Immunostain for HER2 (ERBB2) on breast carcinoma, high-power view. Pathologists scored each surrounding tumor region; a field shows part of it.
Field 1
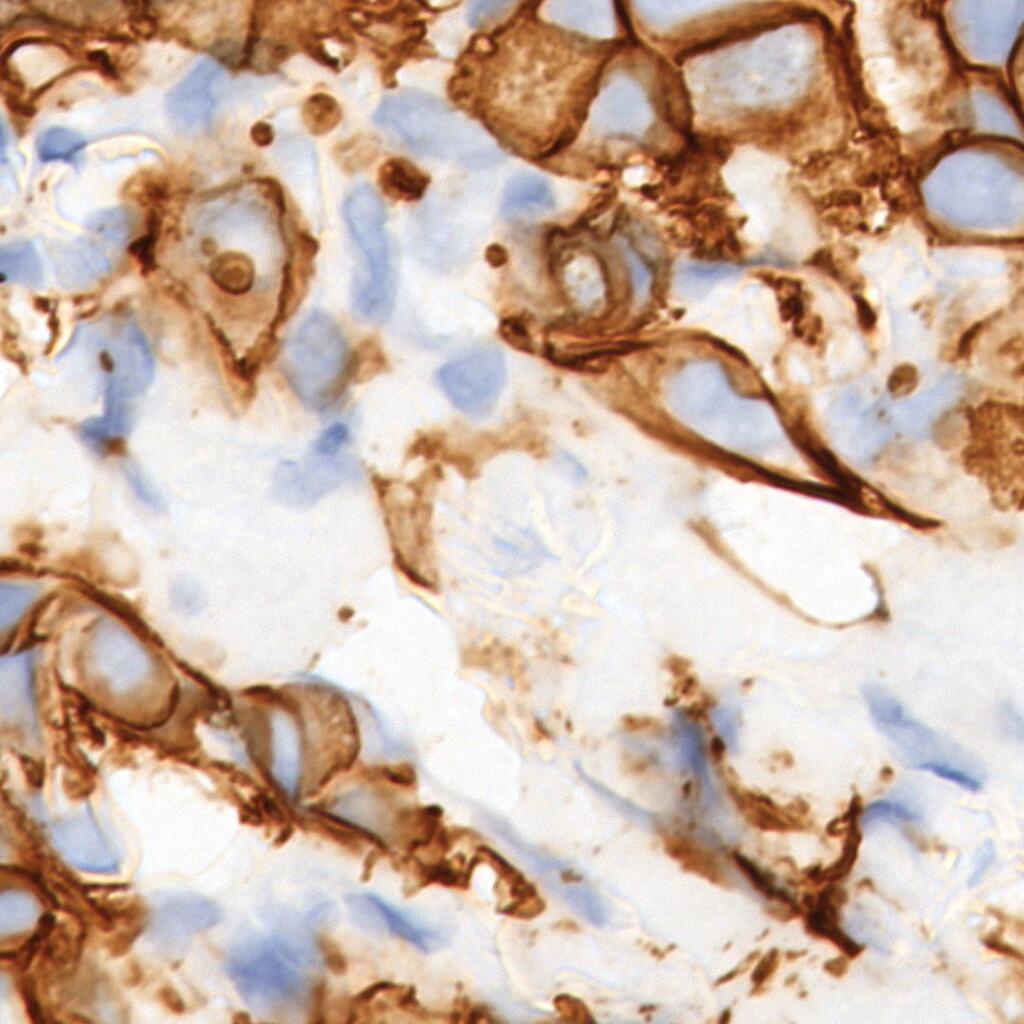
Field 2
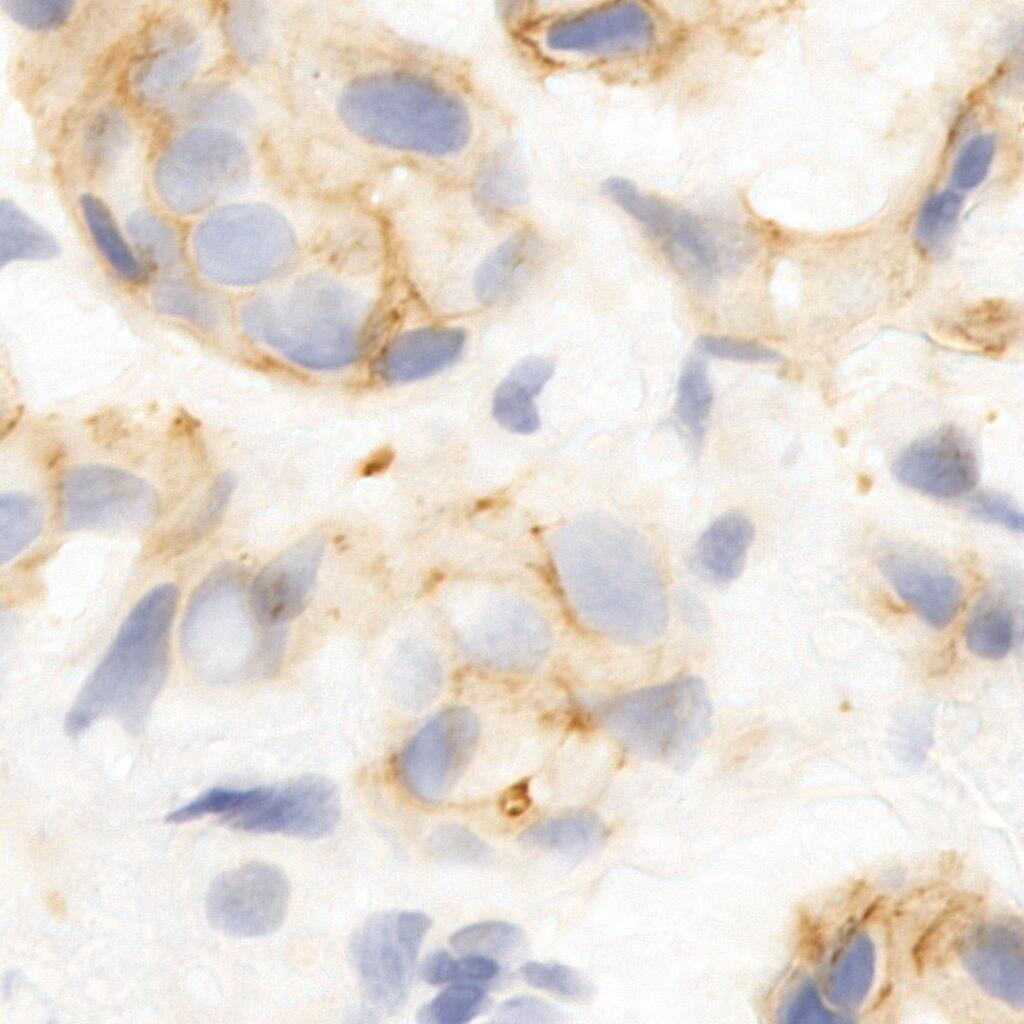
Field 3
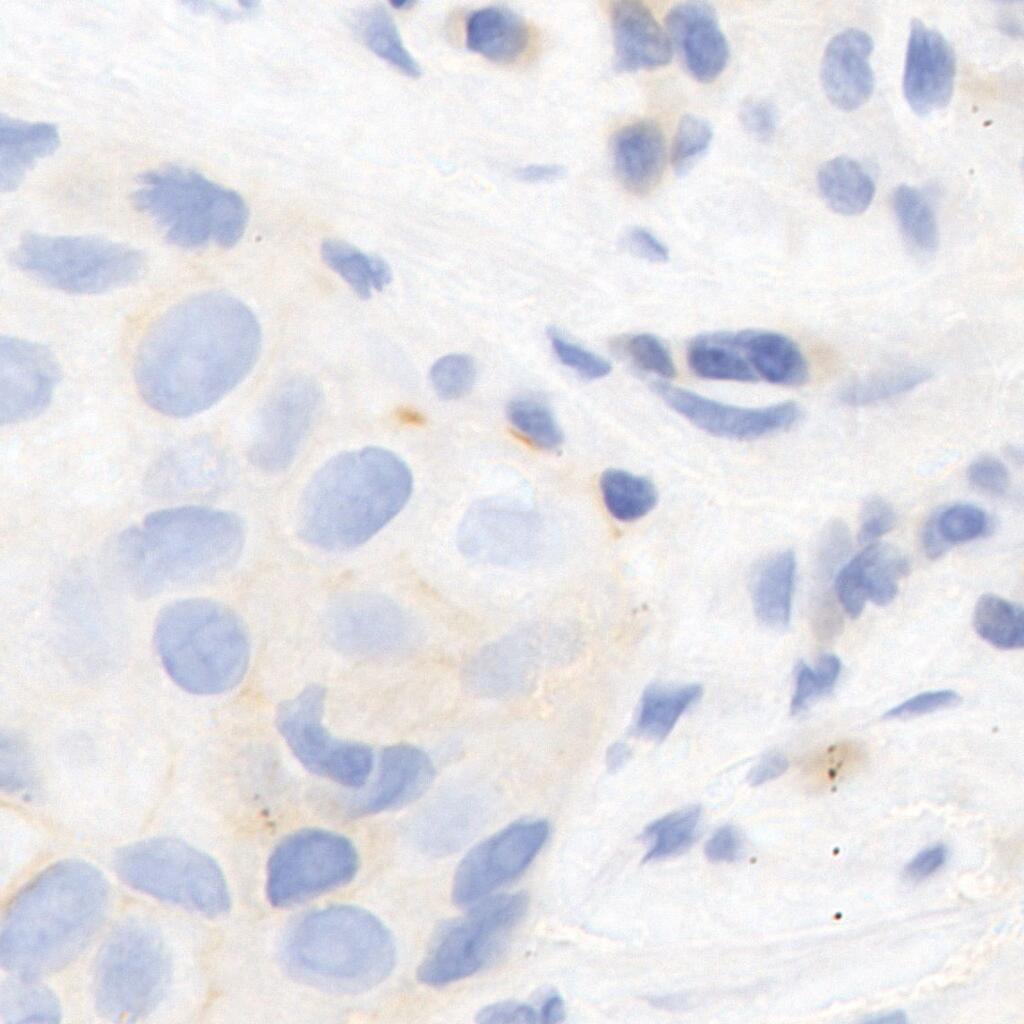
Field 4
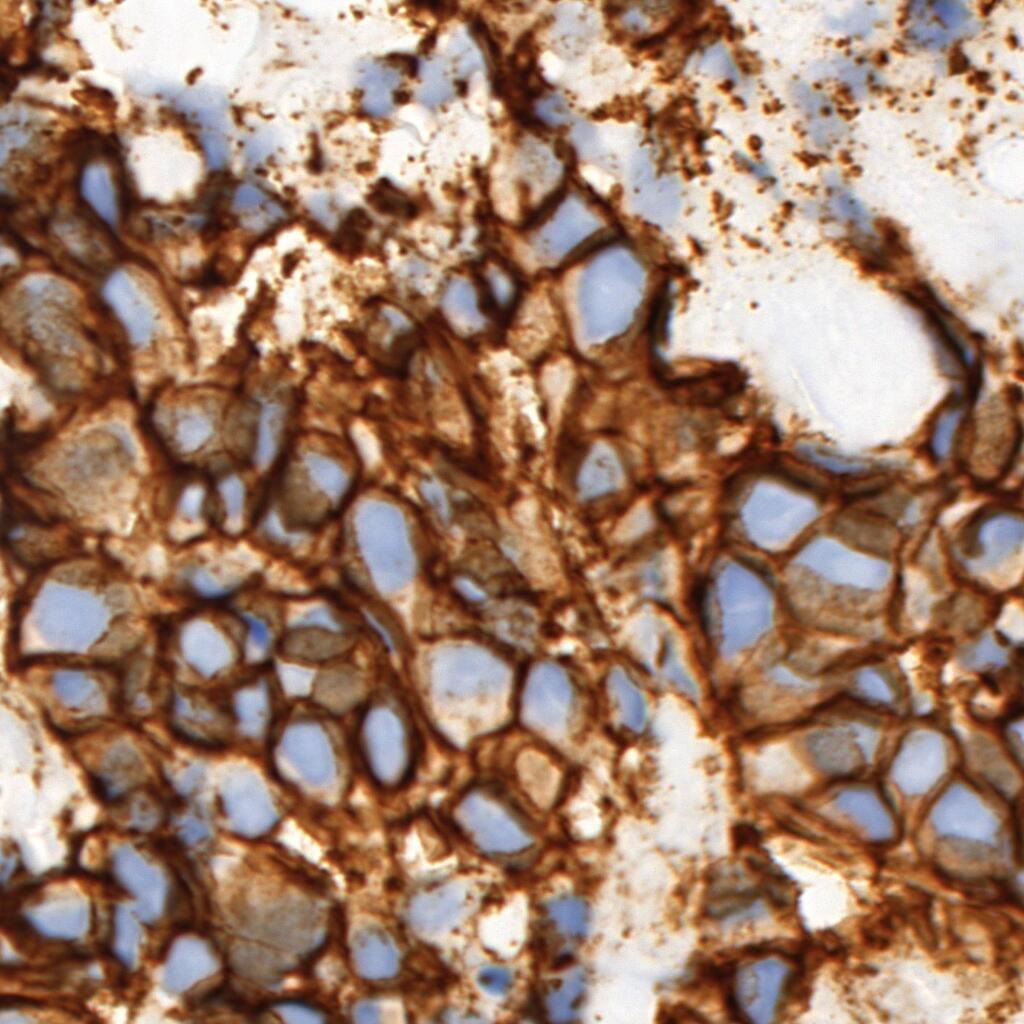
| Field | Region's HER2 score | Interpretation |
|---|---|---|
| 1 | 3+ | positive |
| 2 | 1+ | negative |
| 3 | 0 | negative |
| 4 | 3+ | positive |